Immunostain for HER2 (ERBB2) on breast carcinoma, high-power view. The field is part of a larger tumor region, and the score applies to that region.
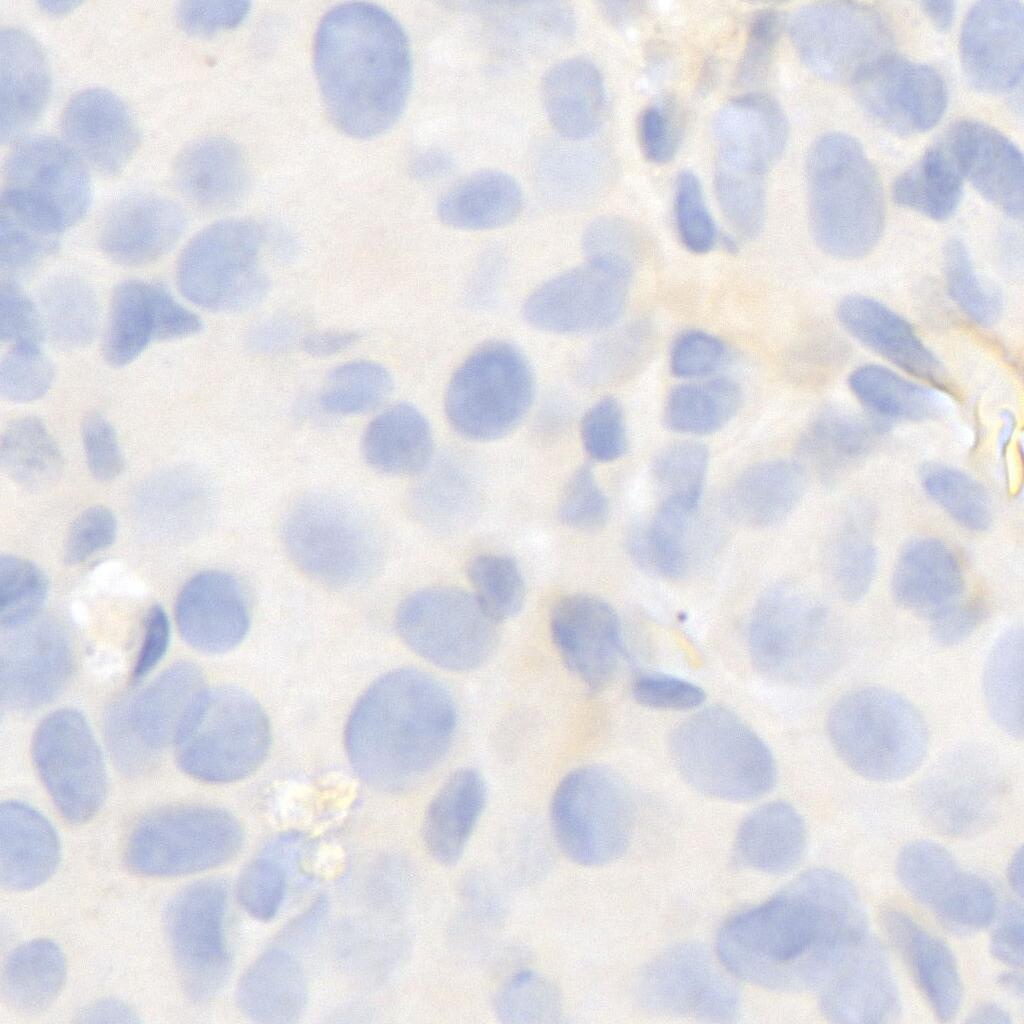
IHC score of the tumor region: 0 (negative).